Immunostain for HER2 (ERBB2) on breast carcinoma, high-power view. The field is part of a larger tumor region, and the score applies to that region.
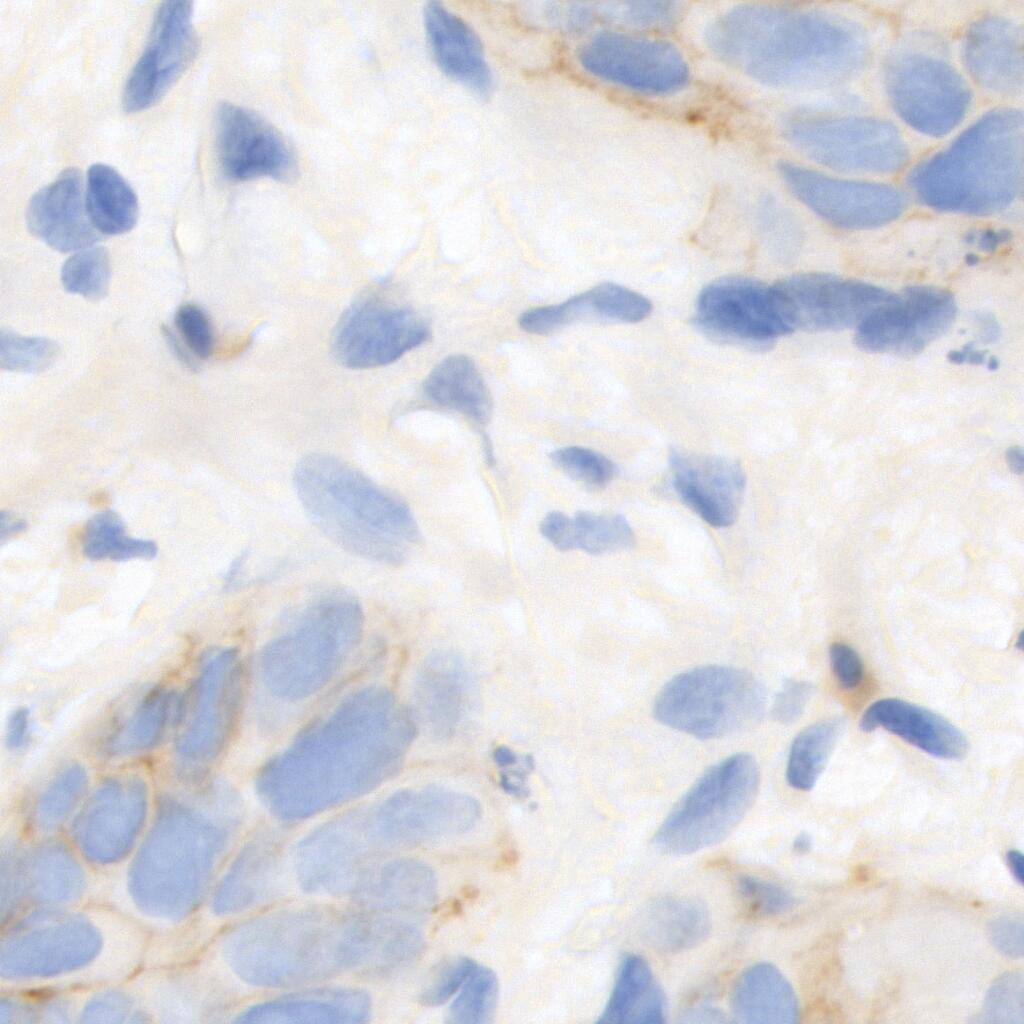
Region's HER2 IHC score: 1+
Interpretation: negative